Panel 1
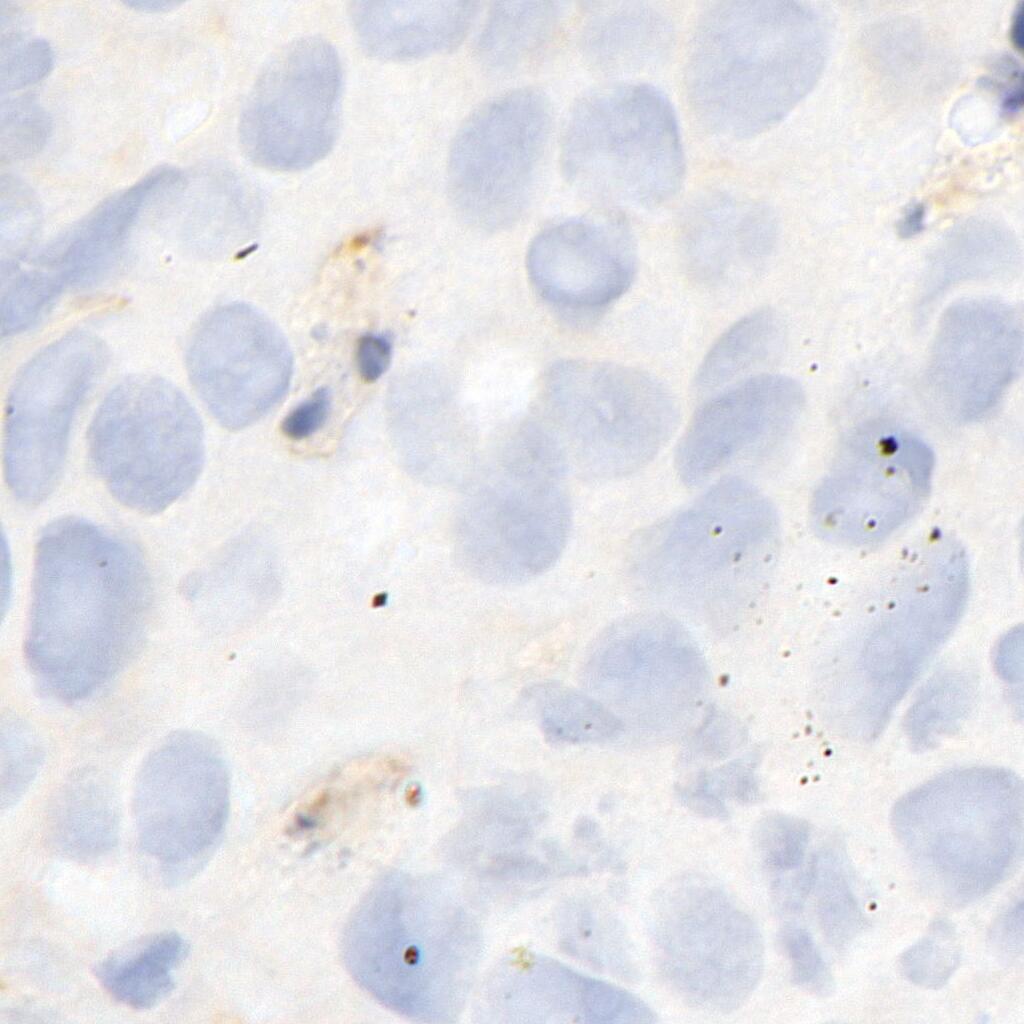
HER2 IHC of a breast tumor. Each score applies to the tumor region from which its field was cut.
{"region_her2_ihc_score": "0", "interpretation": "negative"}
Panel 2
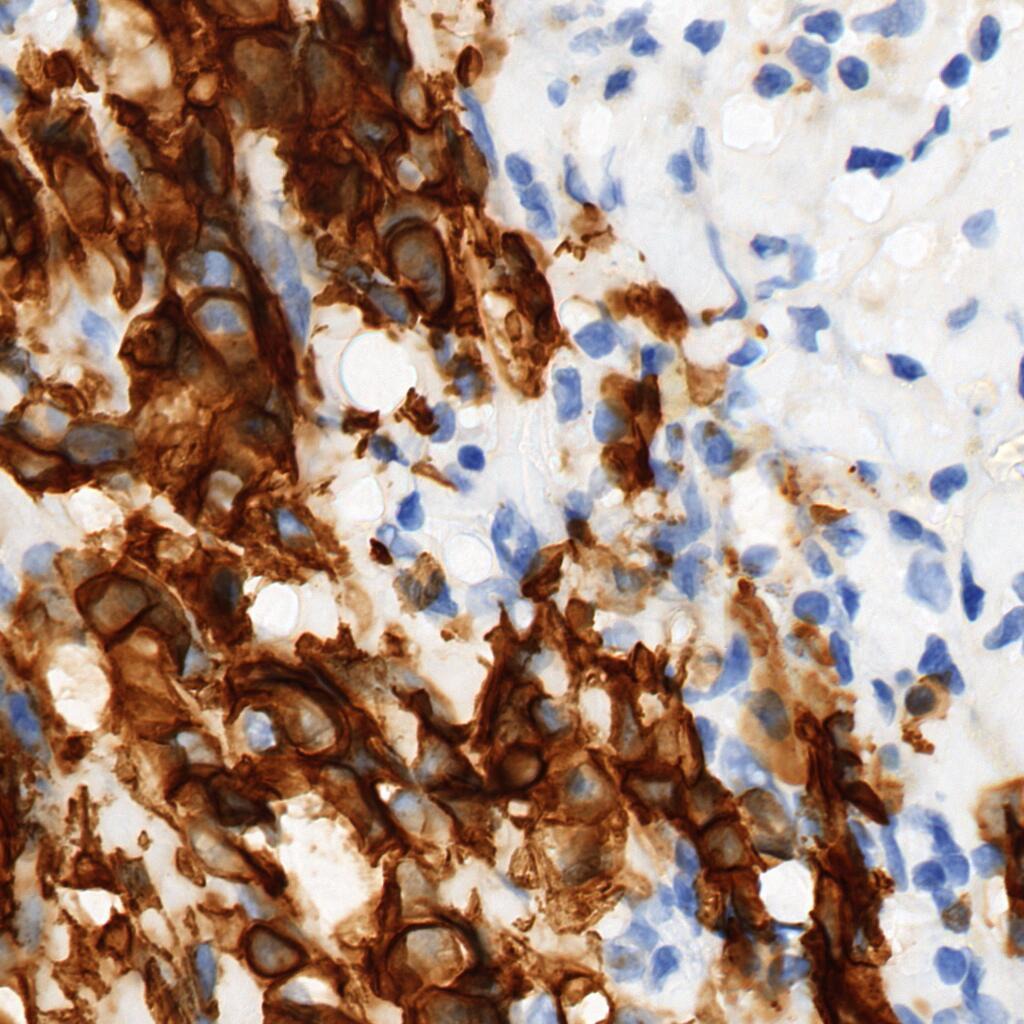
{"region_her2_score": "3+", "interpretation": "positive"}
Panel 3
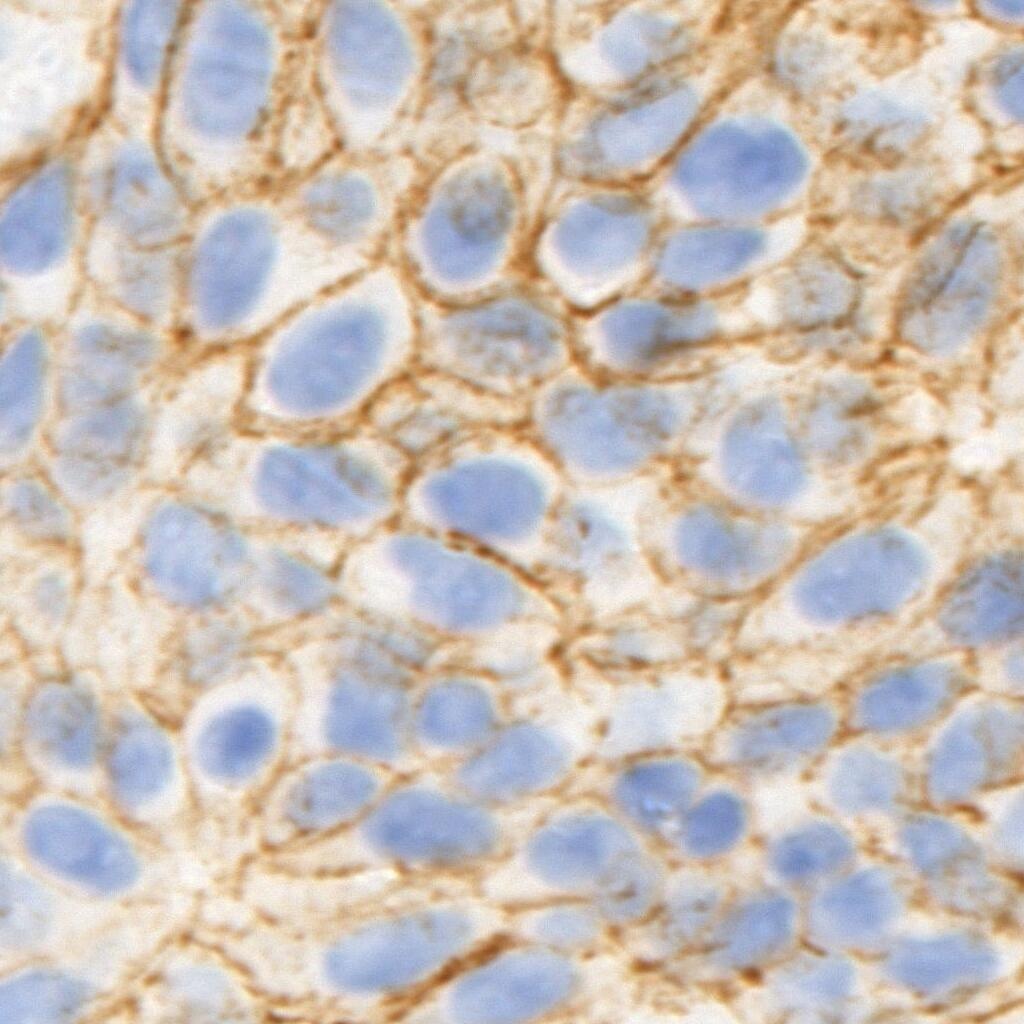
{"region_her2_ihc_score": "2+", "interpretation": "equivocal"}